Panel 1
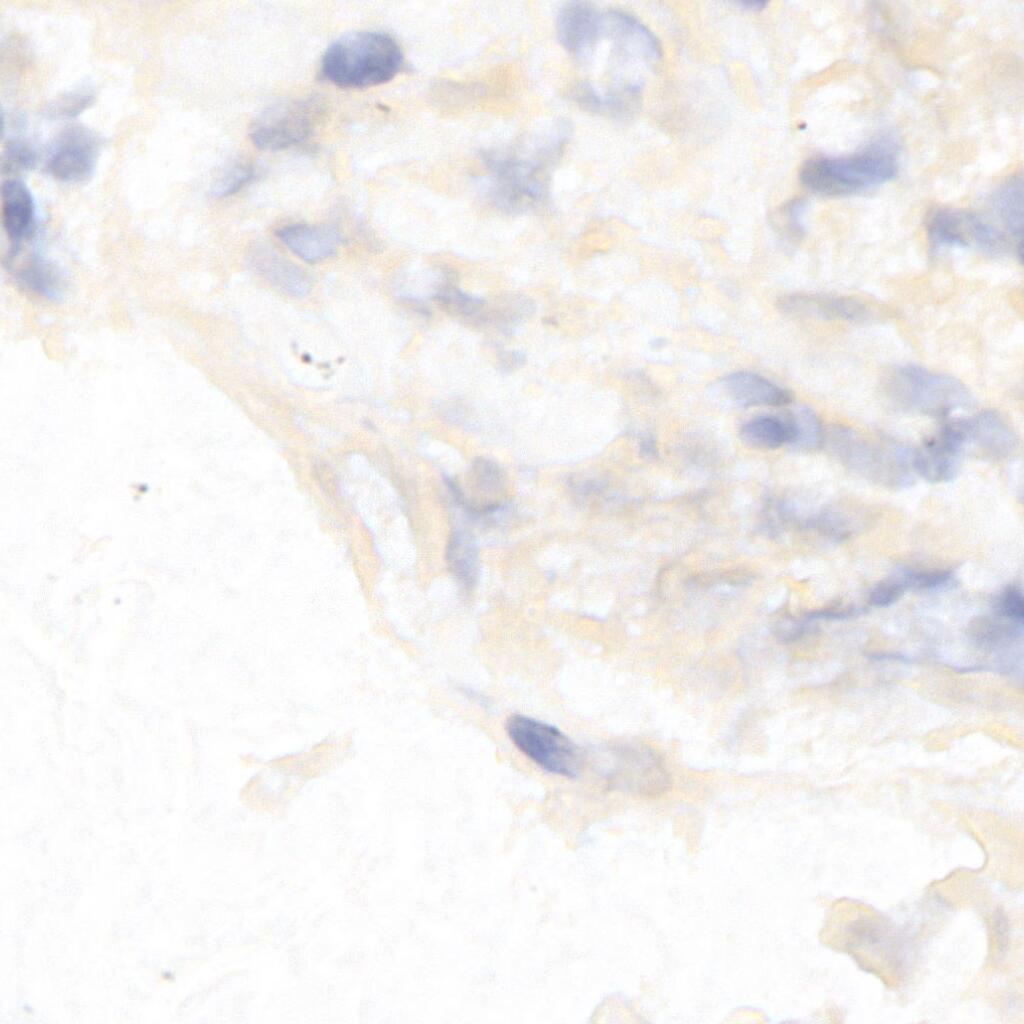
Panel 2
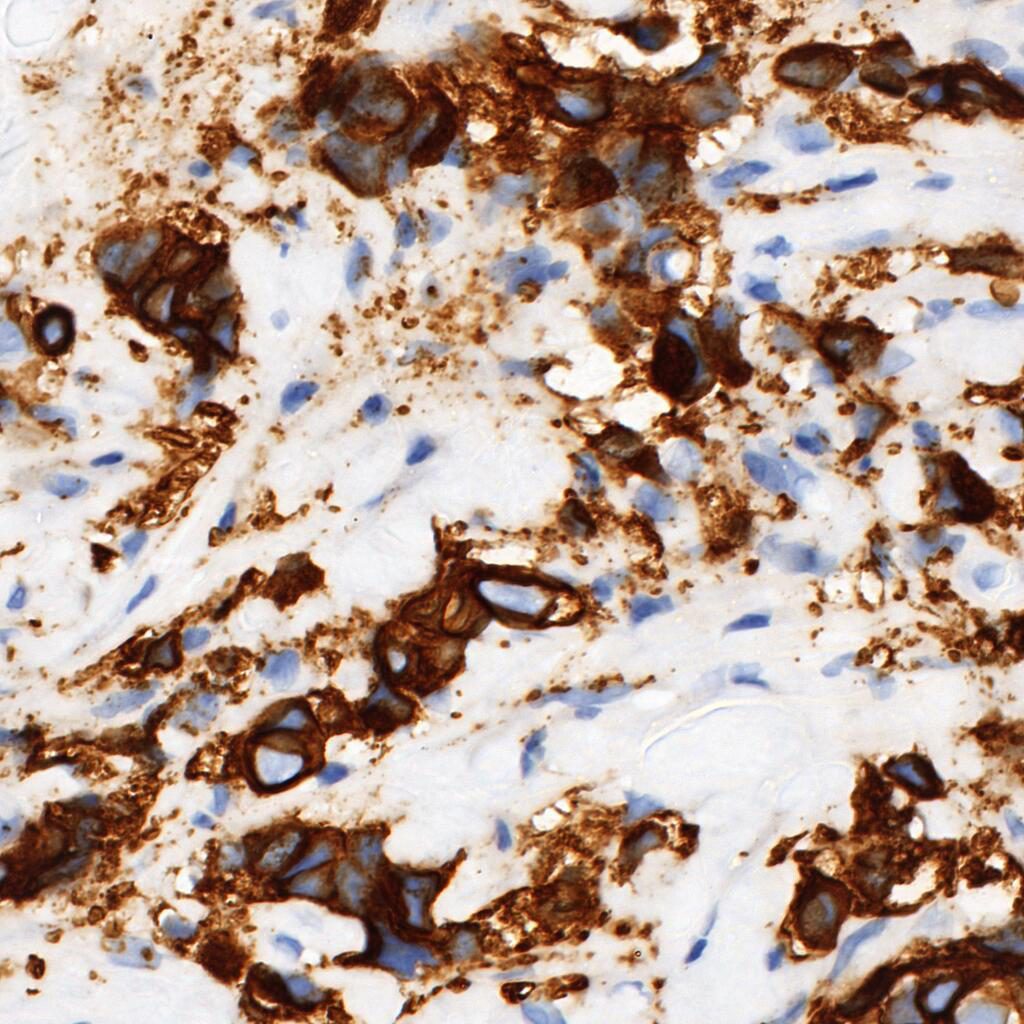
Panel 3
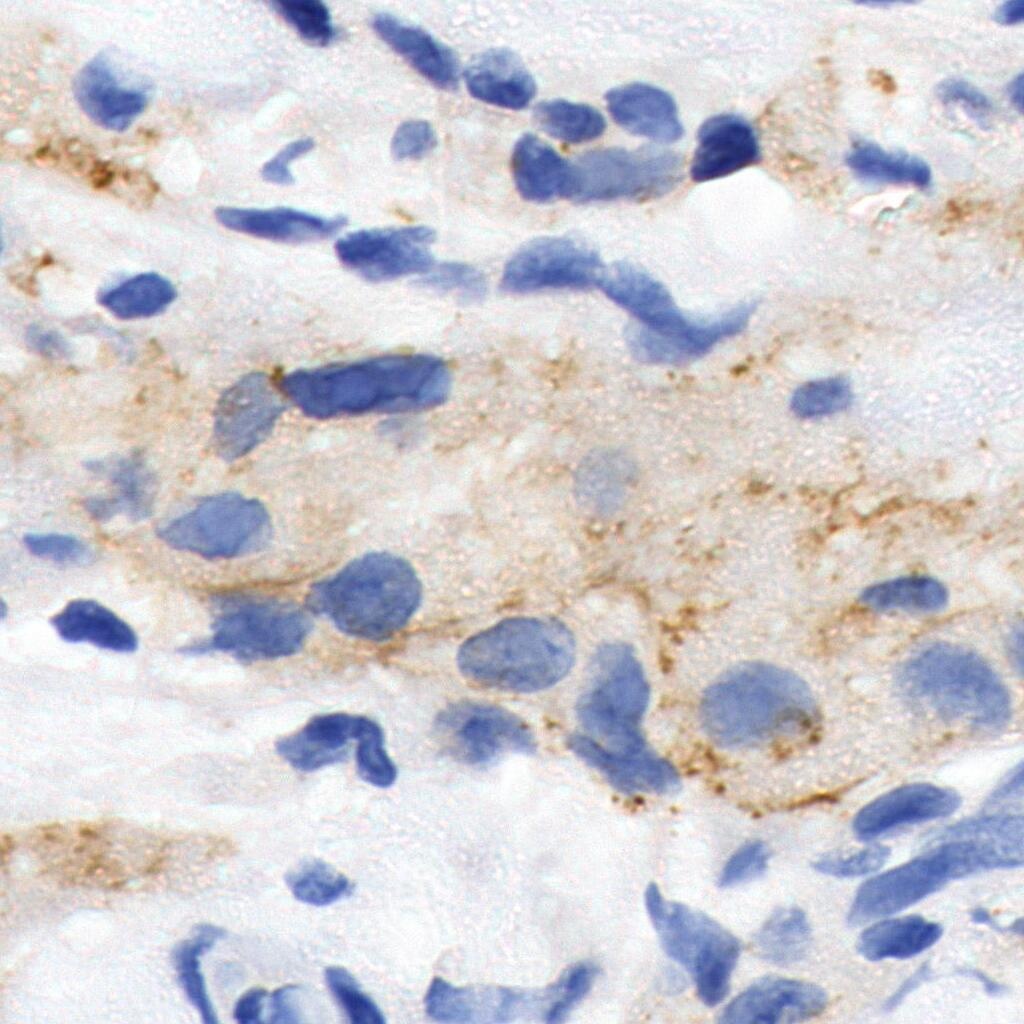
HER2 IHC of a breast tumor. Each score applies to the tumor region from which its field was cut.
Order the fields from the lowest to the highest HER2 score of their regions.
Panel 1 (0), Panel 3 (2+), Panel 2 (3+).
Panel 1: negative.
Panel 2: positive.
Panel 3: equivocal.